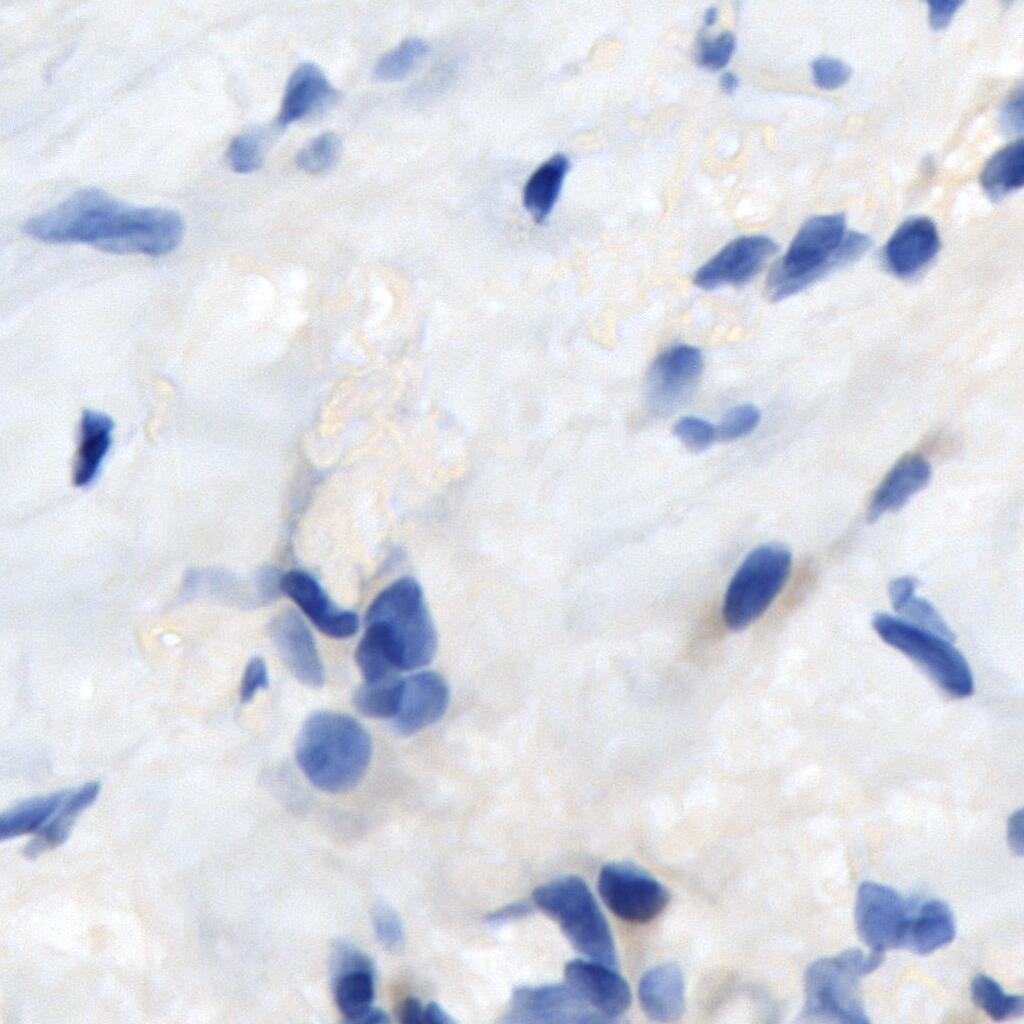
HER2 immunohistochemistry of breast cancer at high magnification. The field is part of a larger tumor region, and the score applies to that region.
The region scores 0, which is negative.